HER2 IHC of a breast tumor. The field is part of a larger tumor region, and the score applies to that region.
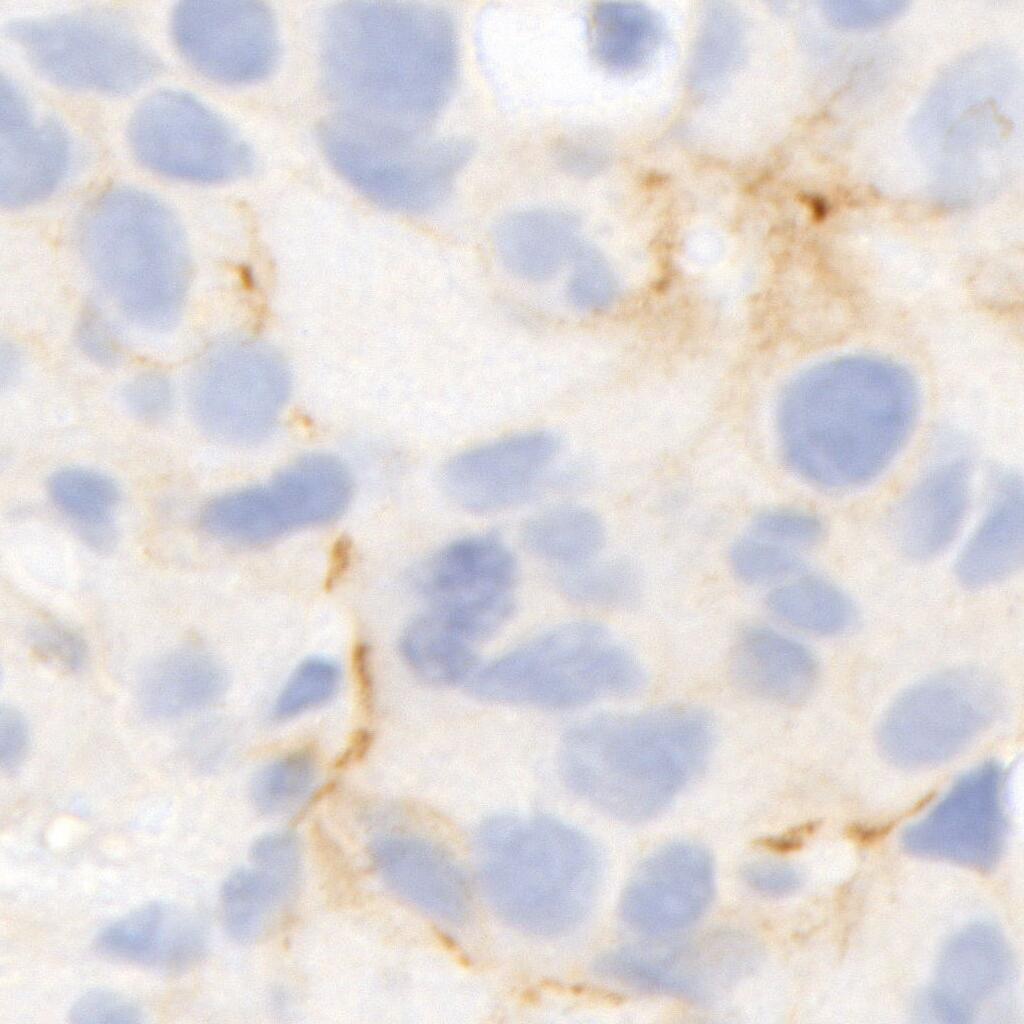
IHC score of the tumor region: 1+, negative.